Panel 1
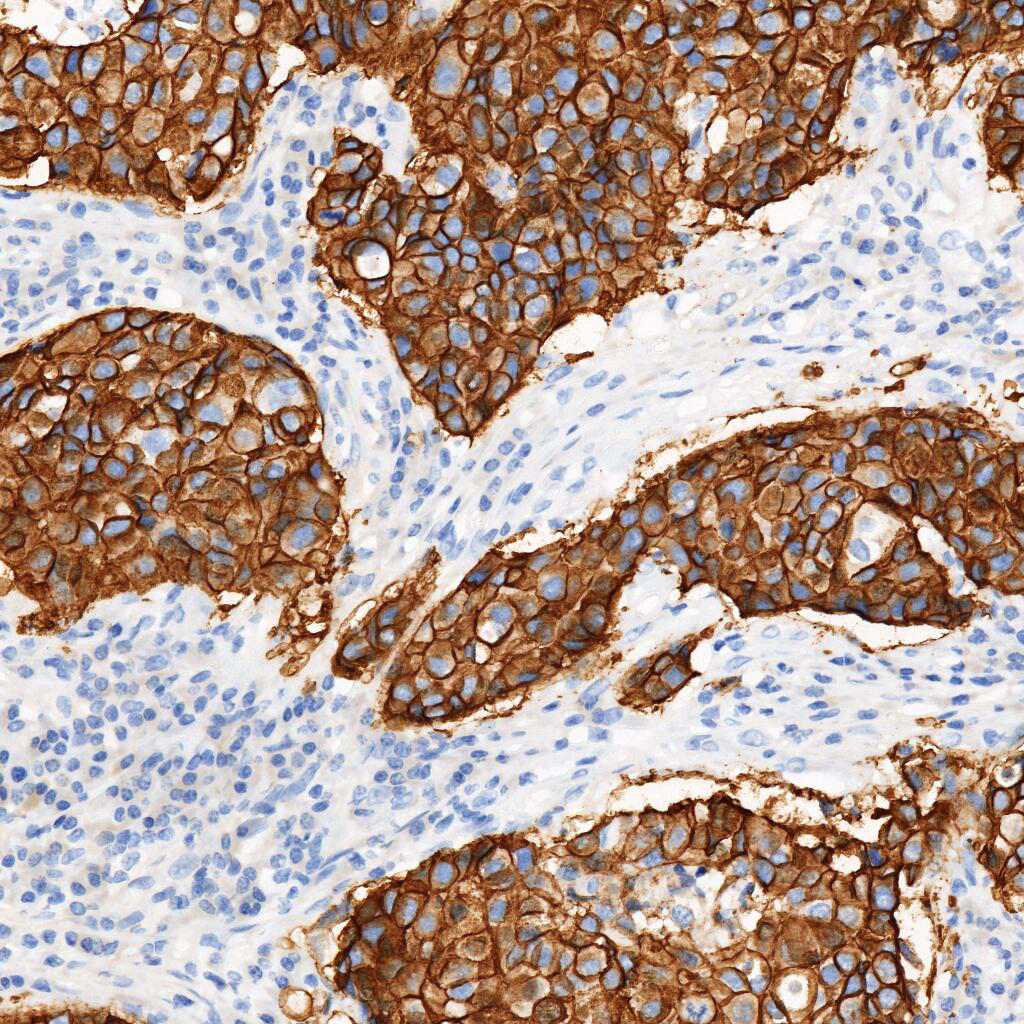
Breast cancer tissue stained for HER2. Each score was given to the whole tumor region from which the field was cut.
{"region_her2_ihc_score": "3+", "interpretation": "positive"}
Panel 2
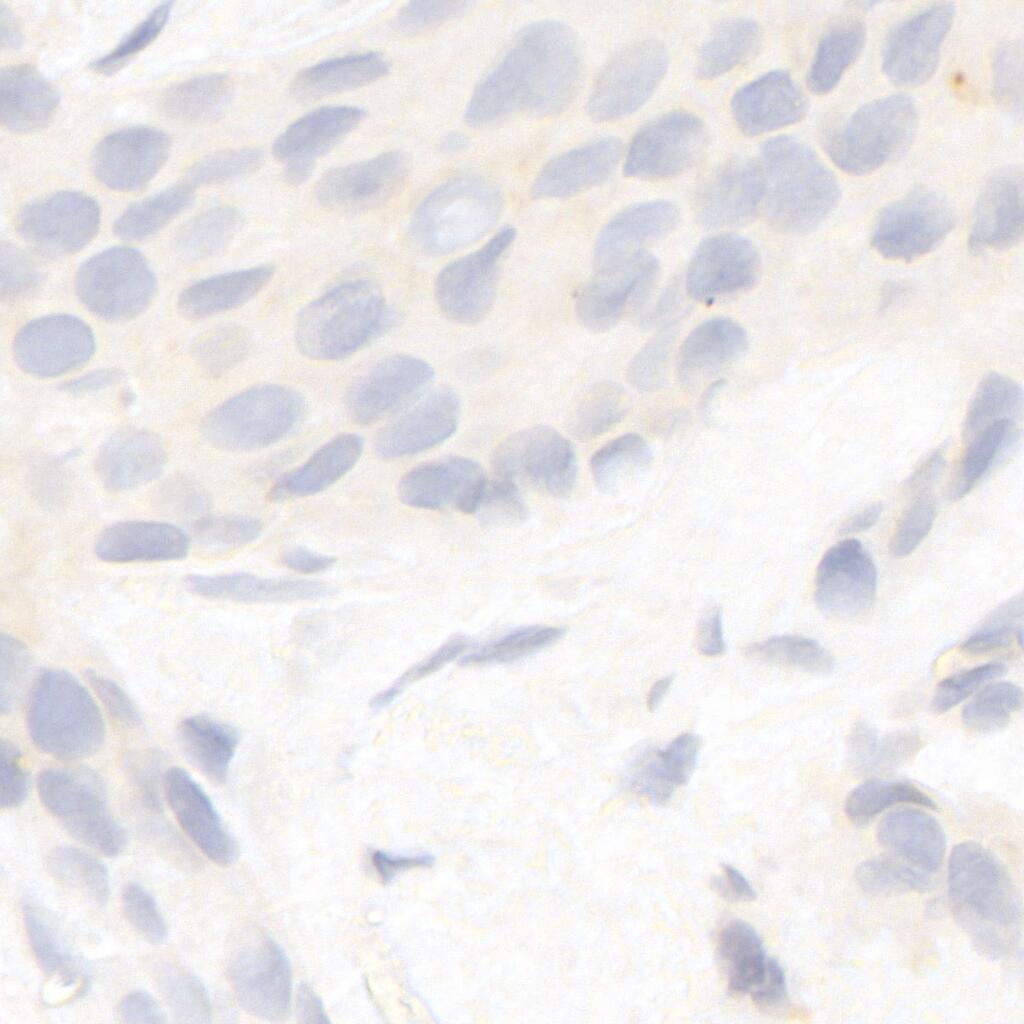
{"region_her2_ihc_score": "0", "interpretation": "negative"}
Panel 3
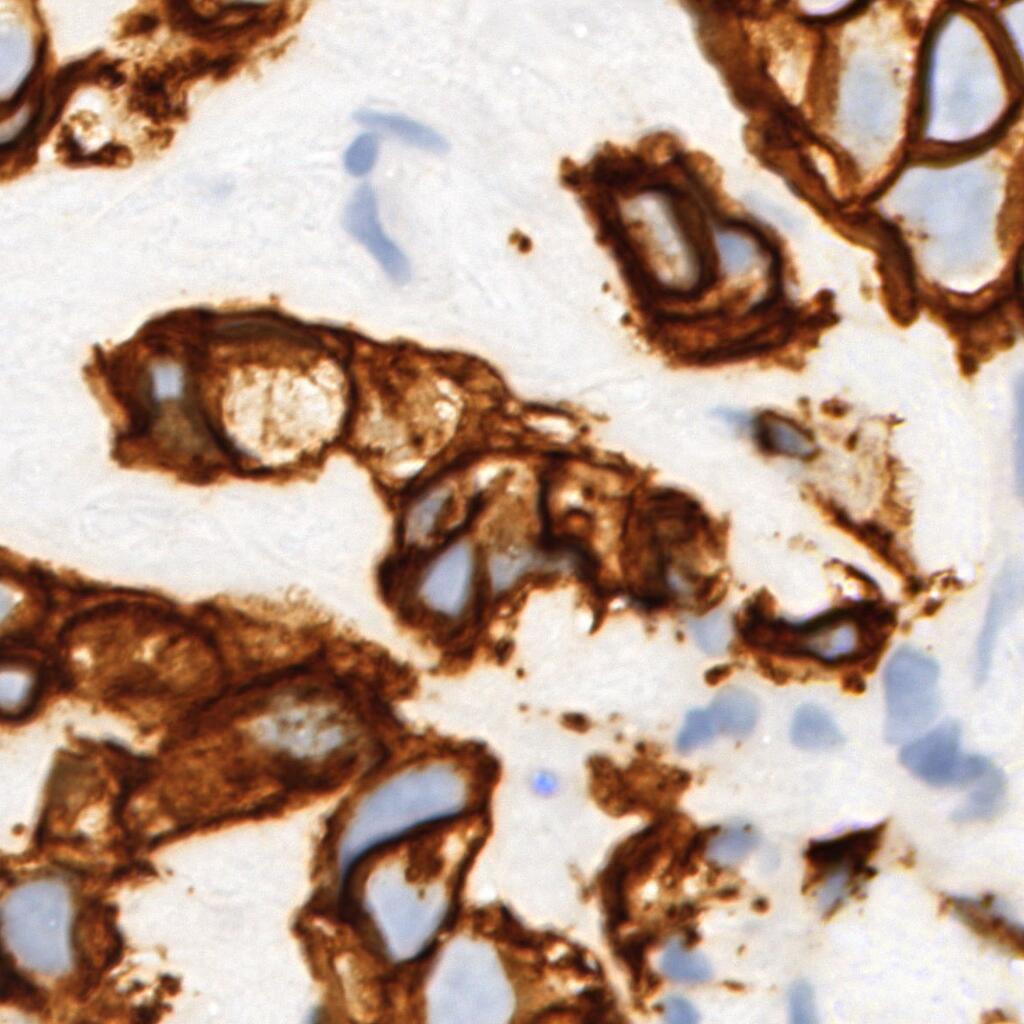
{"region_her2_score": "3+", "interpretation": "positive"}
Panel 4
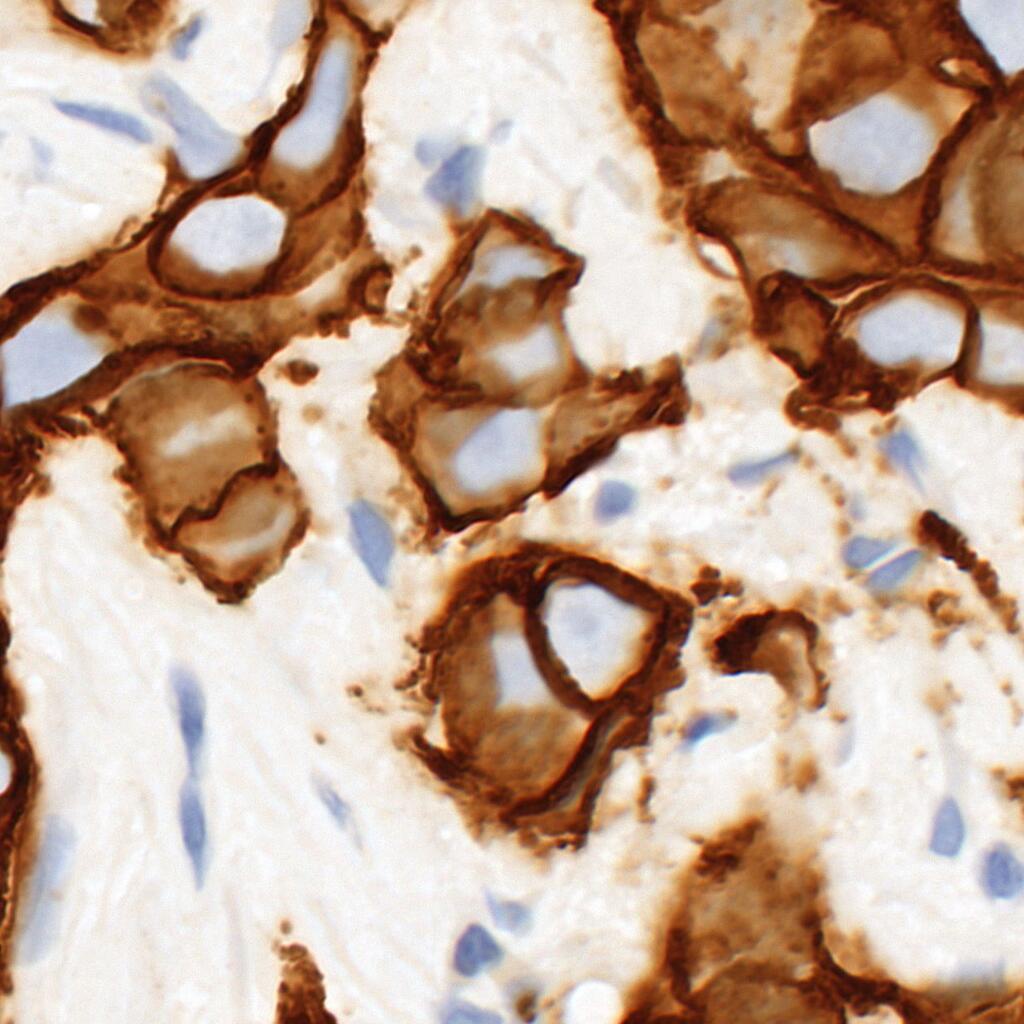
{"region_her2_ihc_score": "3+", "interpretation": "positive"}